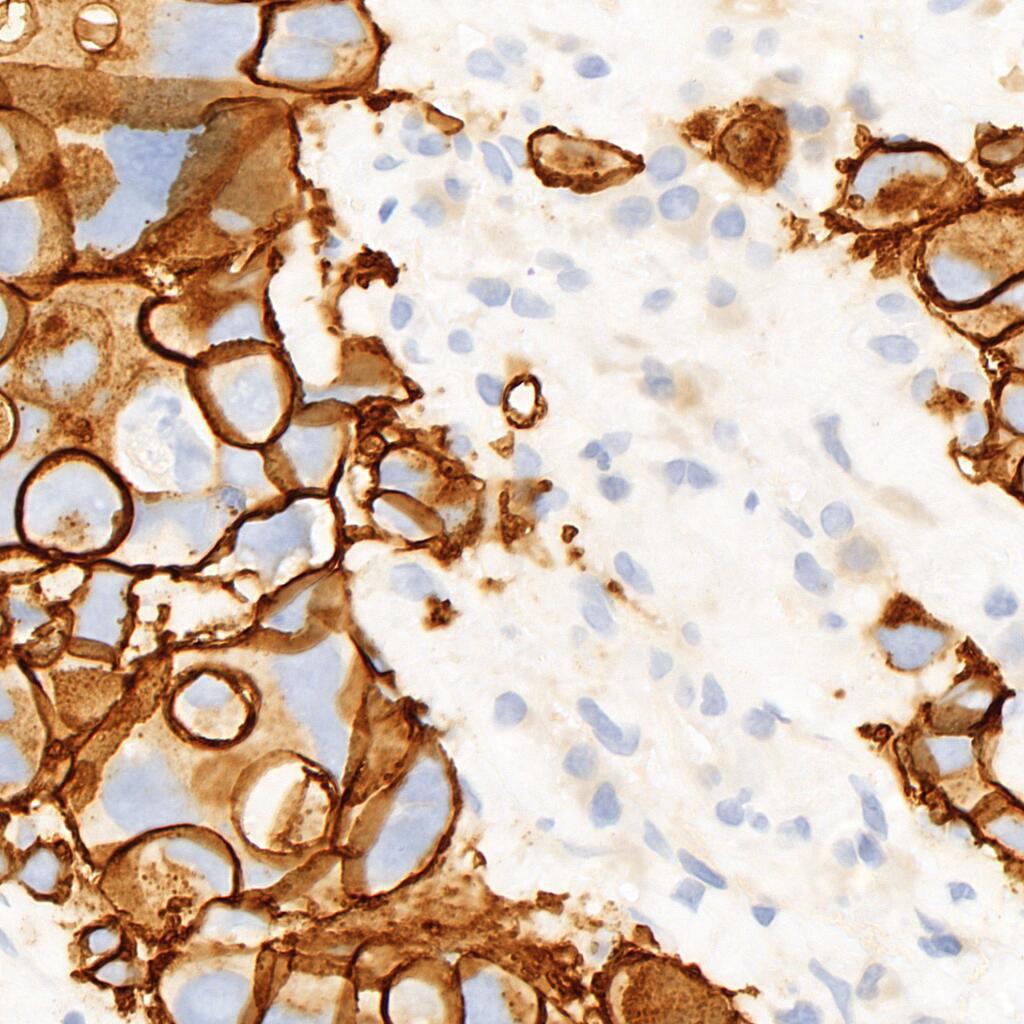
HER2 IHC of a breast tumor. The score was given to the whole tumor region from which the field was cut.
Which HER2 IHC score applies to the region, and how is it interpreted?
Region's HER2 IHC score: 3+, positive. This score means intense, complete circumferential membrane staining in over 10% of tumor cells. A patient's HER2 score is read over the whole tumor, not one field.